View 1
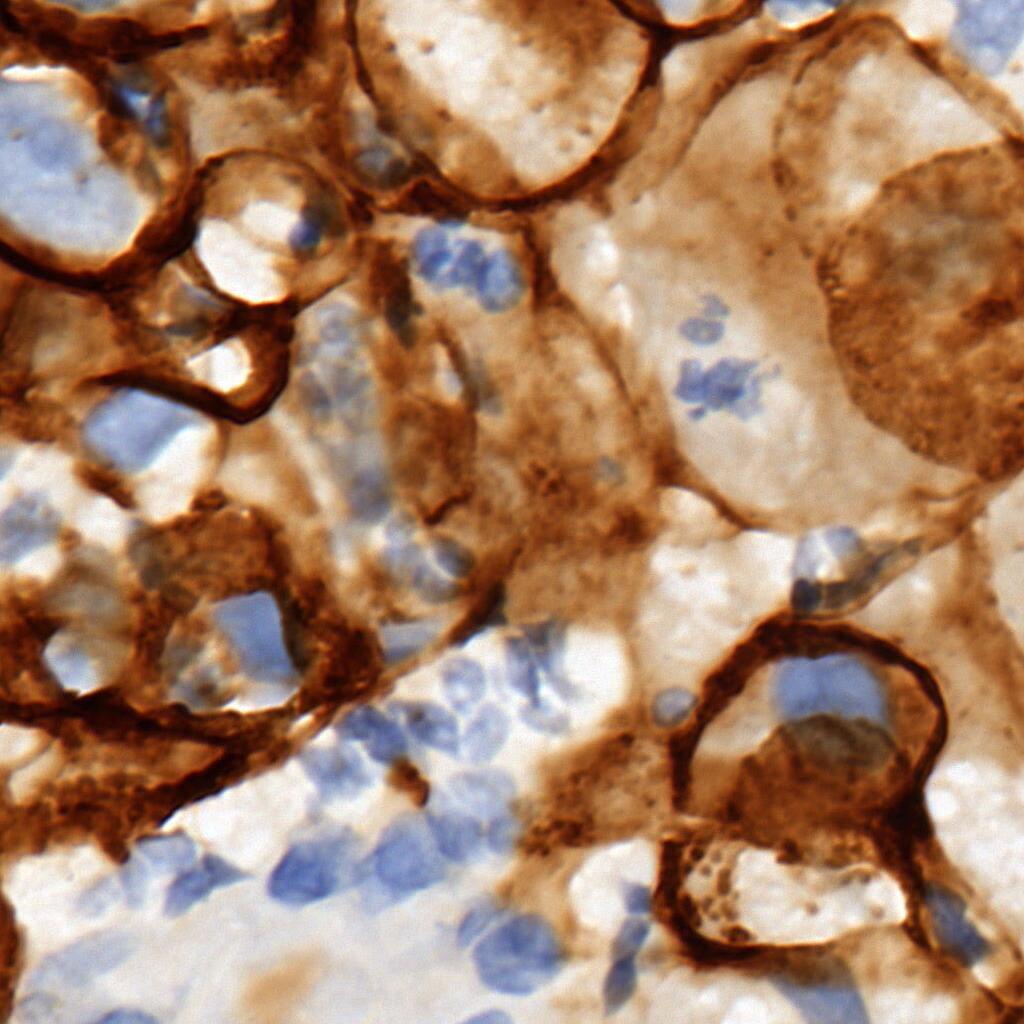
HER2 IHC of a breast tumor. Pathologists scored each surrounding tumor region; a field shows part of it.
Region's HER2 IHC score: 3+, positive. This score means strong, complete circumferential membrane staining in more than 10% of tumor cells.
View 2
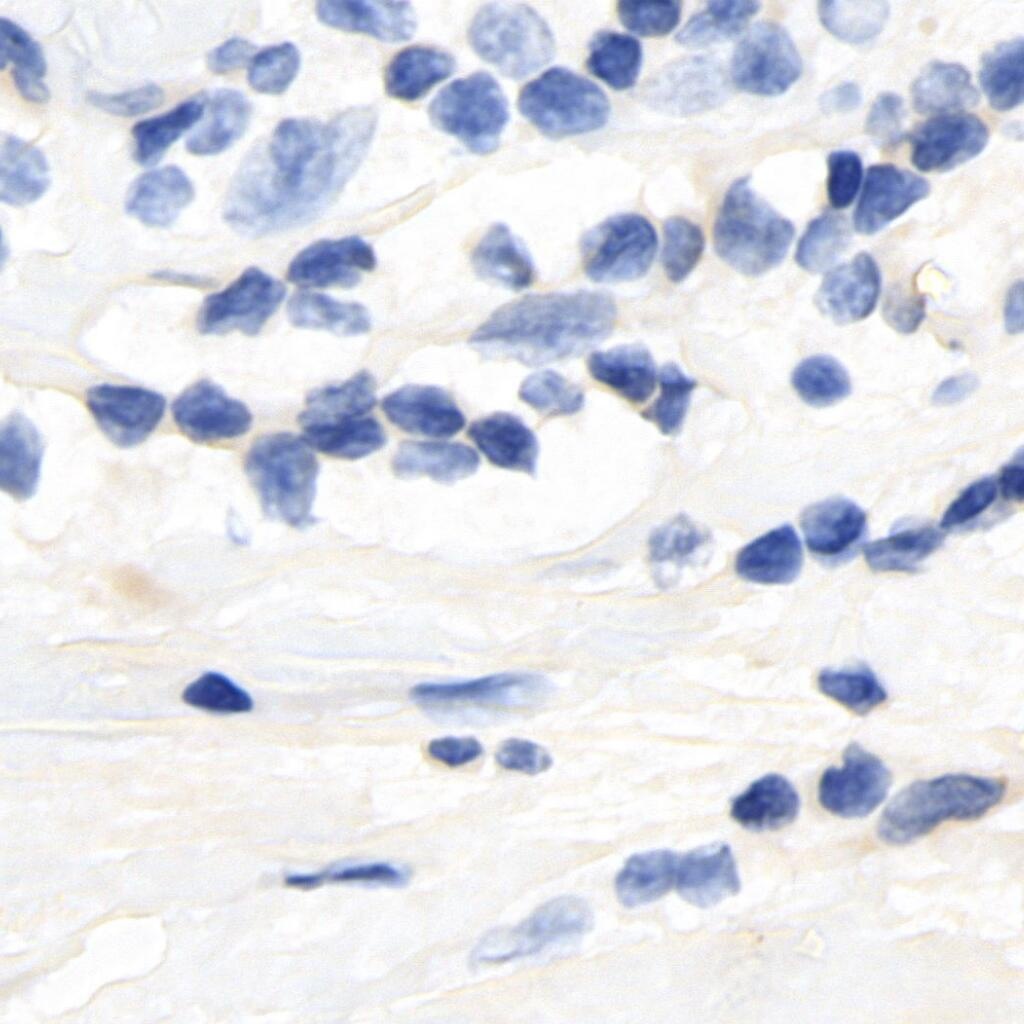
IHC score of the tumor region: 0, negative.
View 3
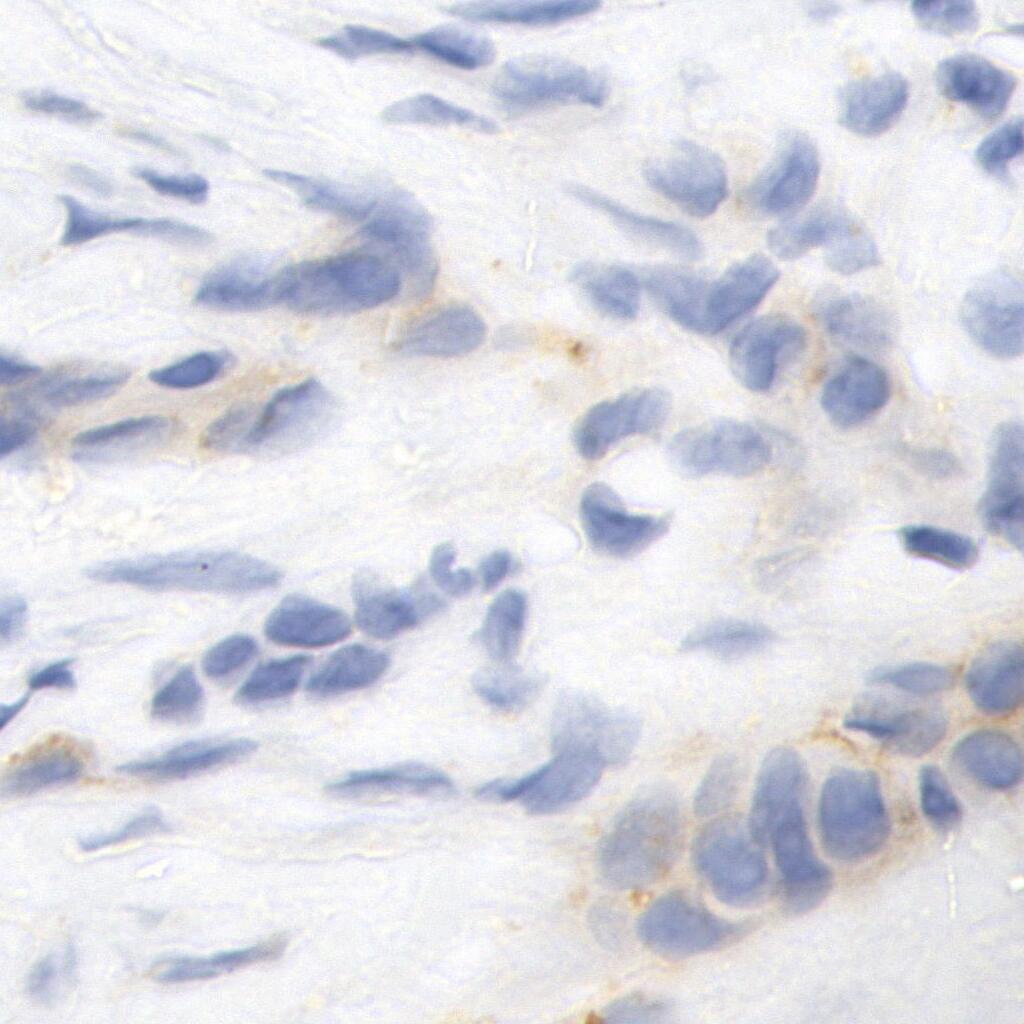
The region scores 1+, which is negative.